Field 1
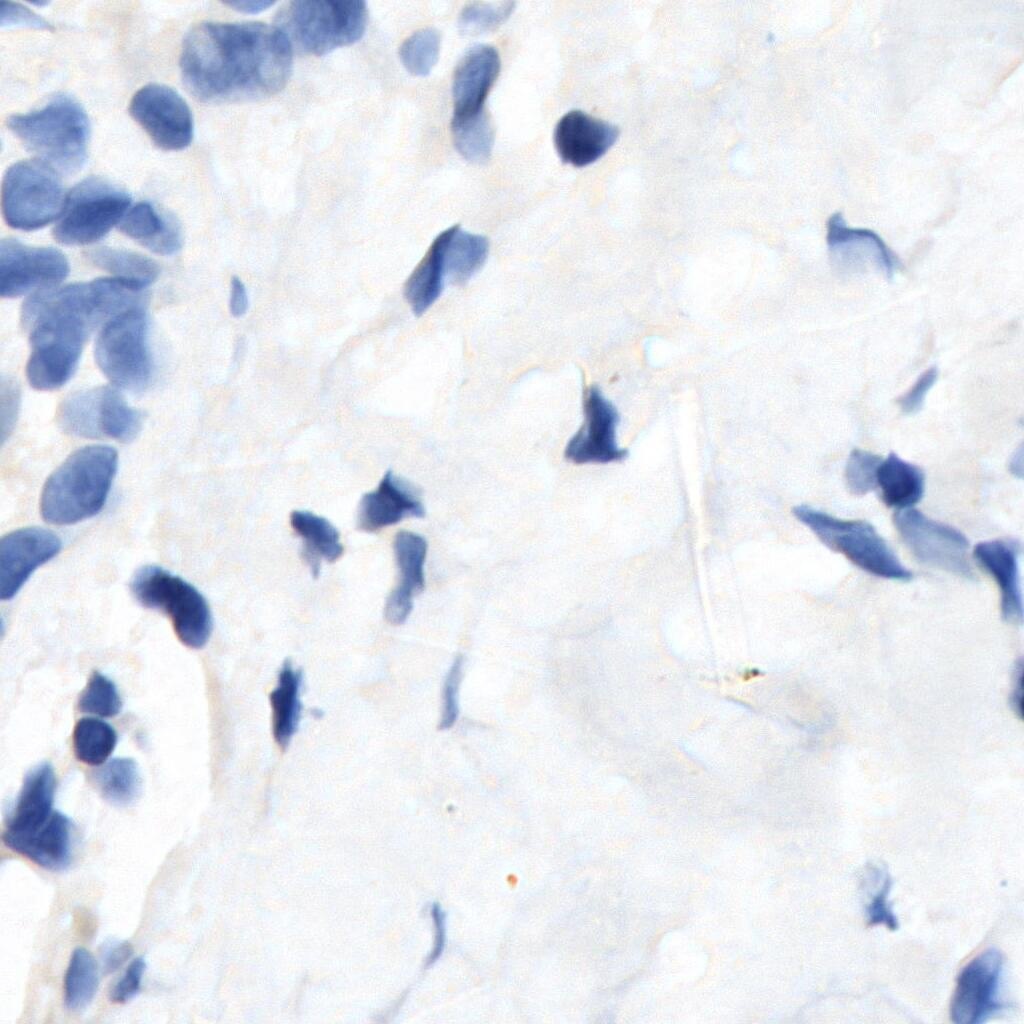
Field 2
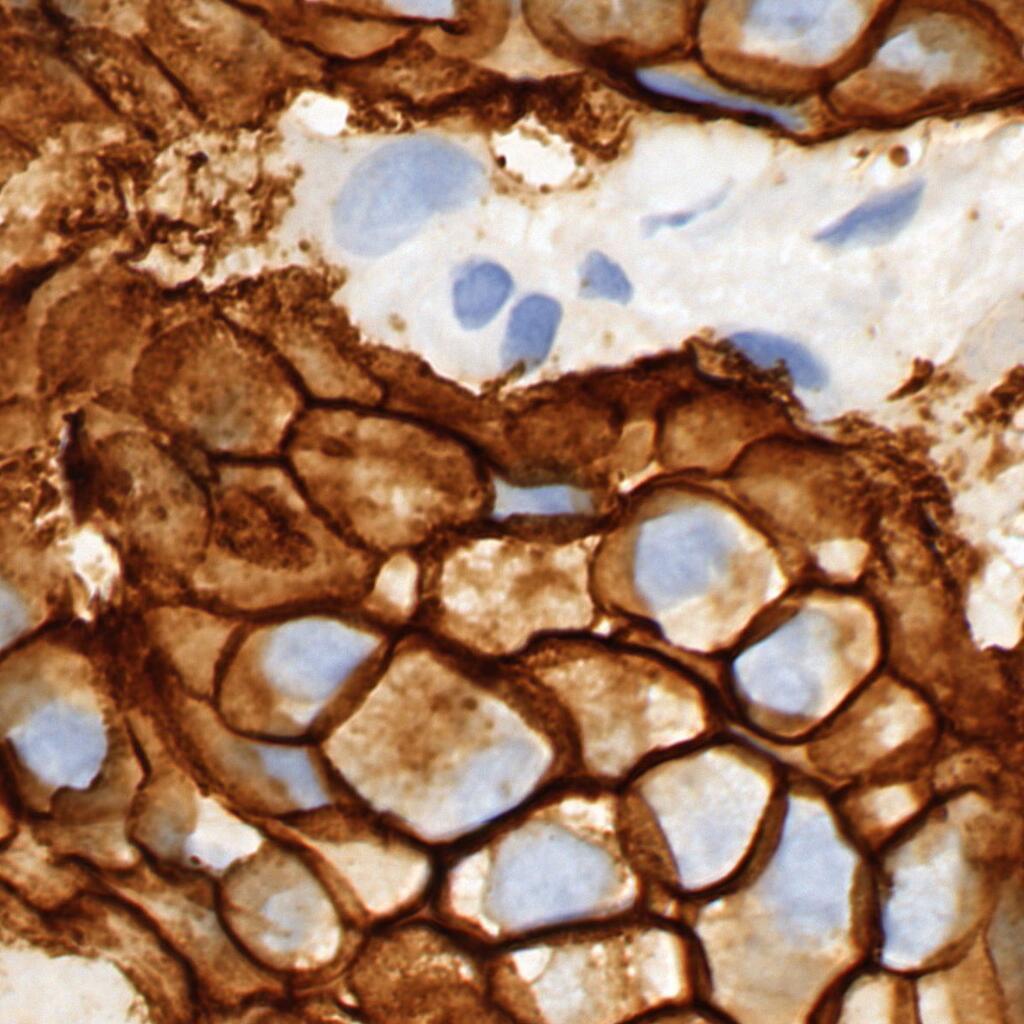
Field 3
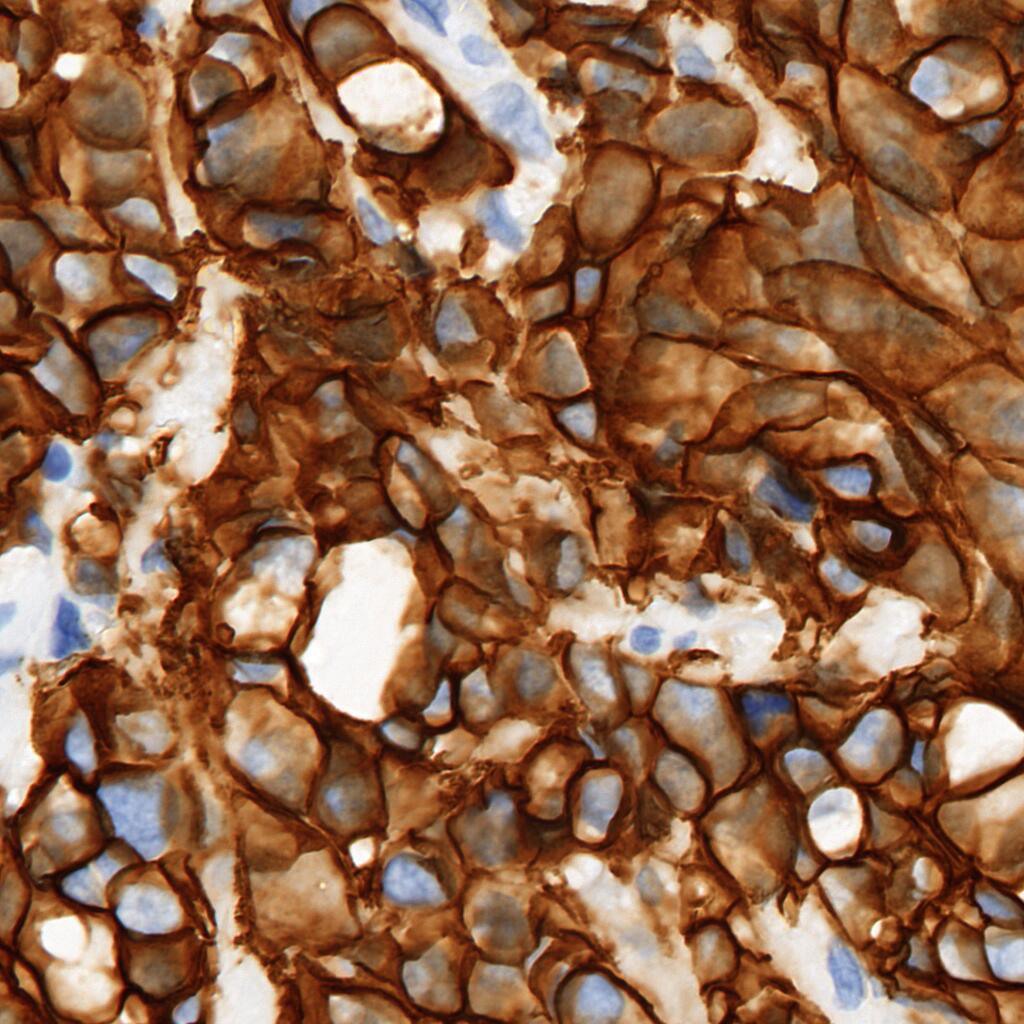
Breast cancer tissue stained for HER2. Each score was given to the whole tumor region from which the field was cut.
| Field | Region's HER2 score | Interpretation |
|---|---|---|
| 1 | 0 | negative |
| 2 | 3+ | positive |
| 3 | 3+ | positive |